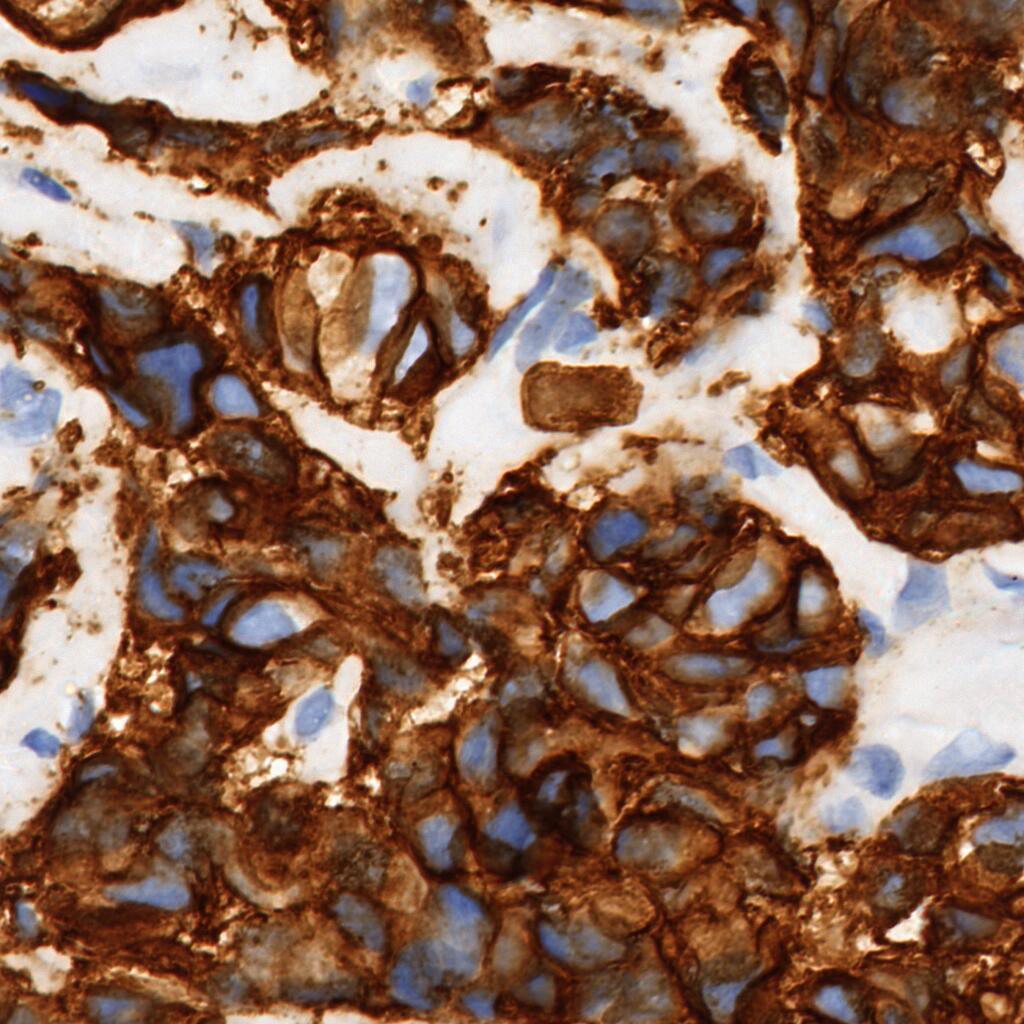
Breast carcinoma, HER2 immunostain.
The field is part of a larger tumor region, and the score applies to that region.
Region's HER2 IHC score: 3+ (positive). A patient's HER2 score is read over the whole tumor, not one field.